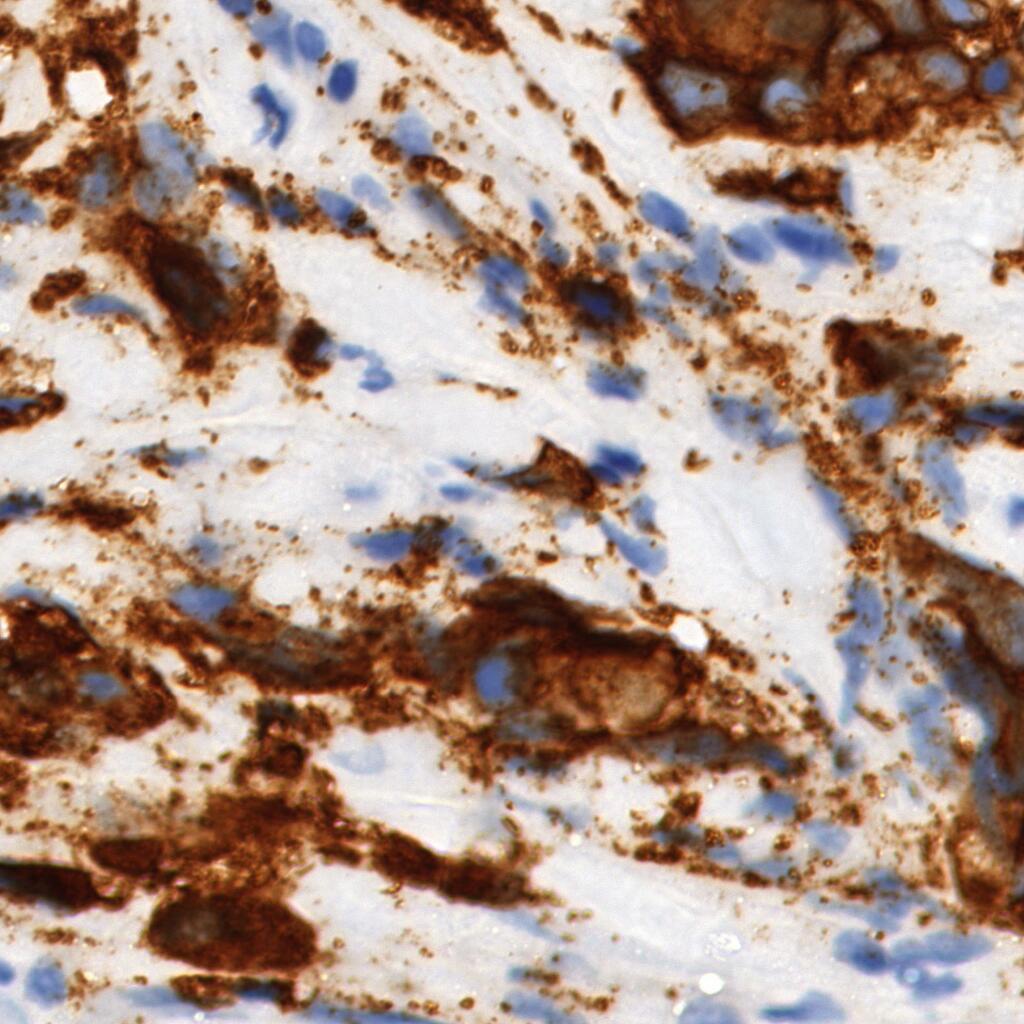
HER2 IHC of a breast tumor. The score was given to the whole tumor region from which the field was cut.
The region is positive for HER2 by immunohistochemistry (score 3+).